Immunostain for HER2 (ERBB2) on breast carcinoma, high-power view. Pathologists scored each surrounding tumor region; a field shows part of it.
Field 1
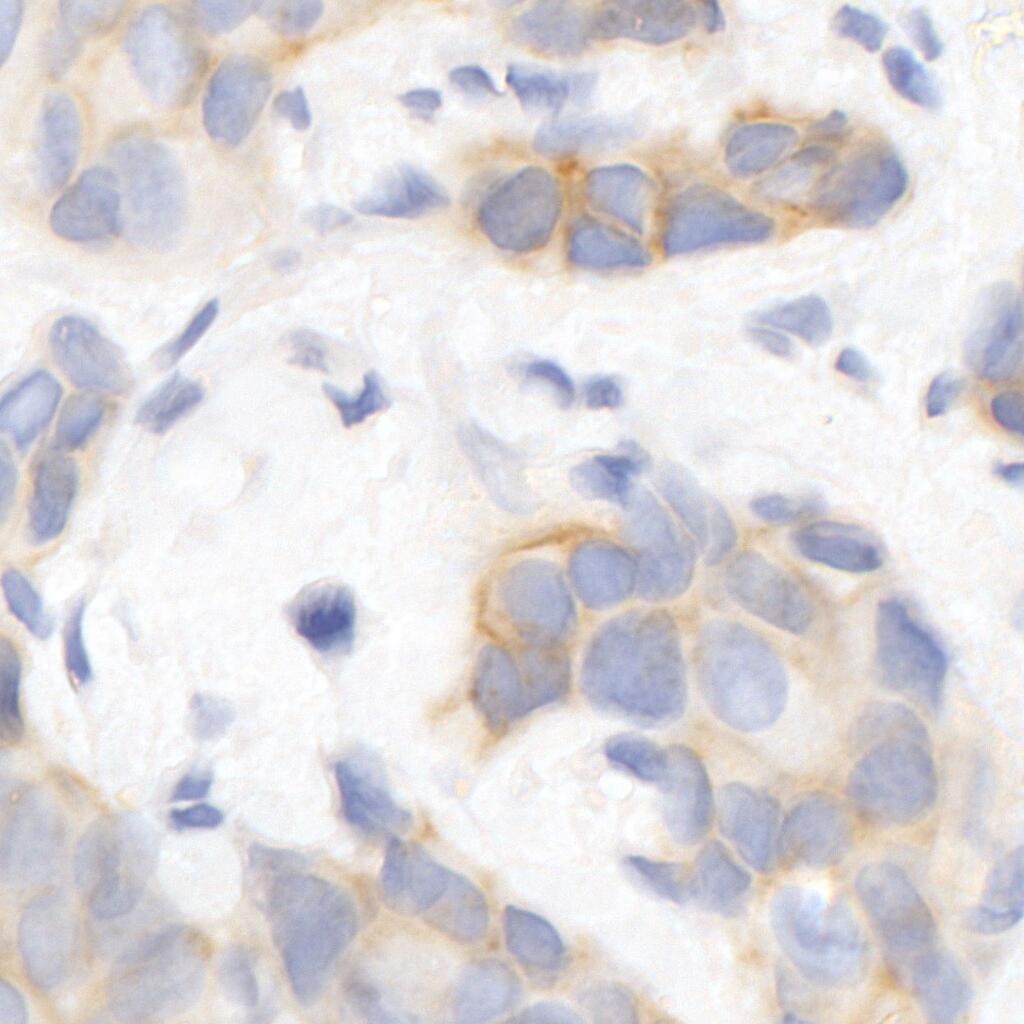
Region's HER2 IHC score: 1+
Interpretation: negative
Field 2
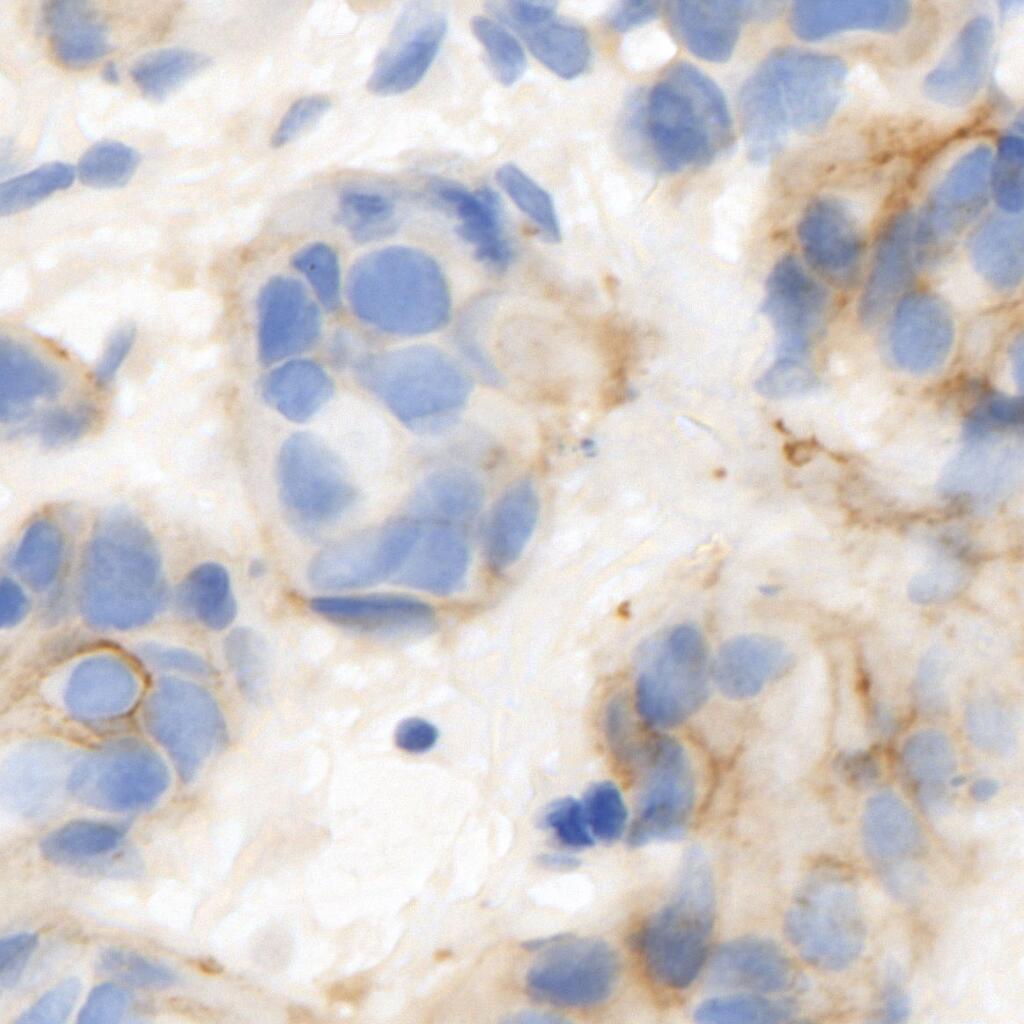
IHC score of the tumor region: 1+
Interpretation: negative
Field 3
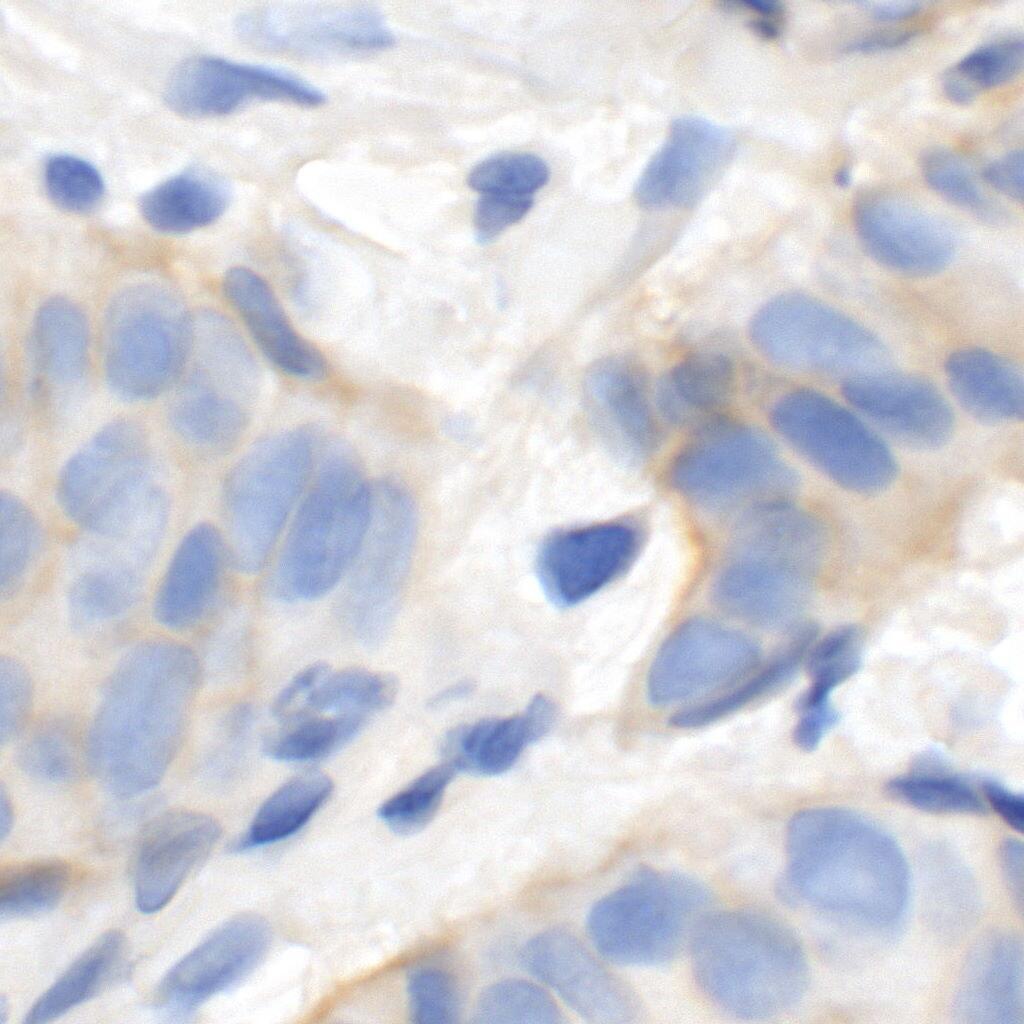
Region's HER2 IHC score: 1+
Interpretation: negative